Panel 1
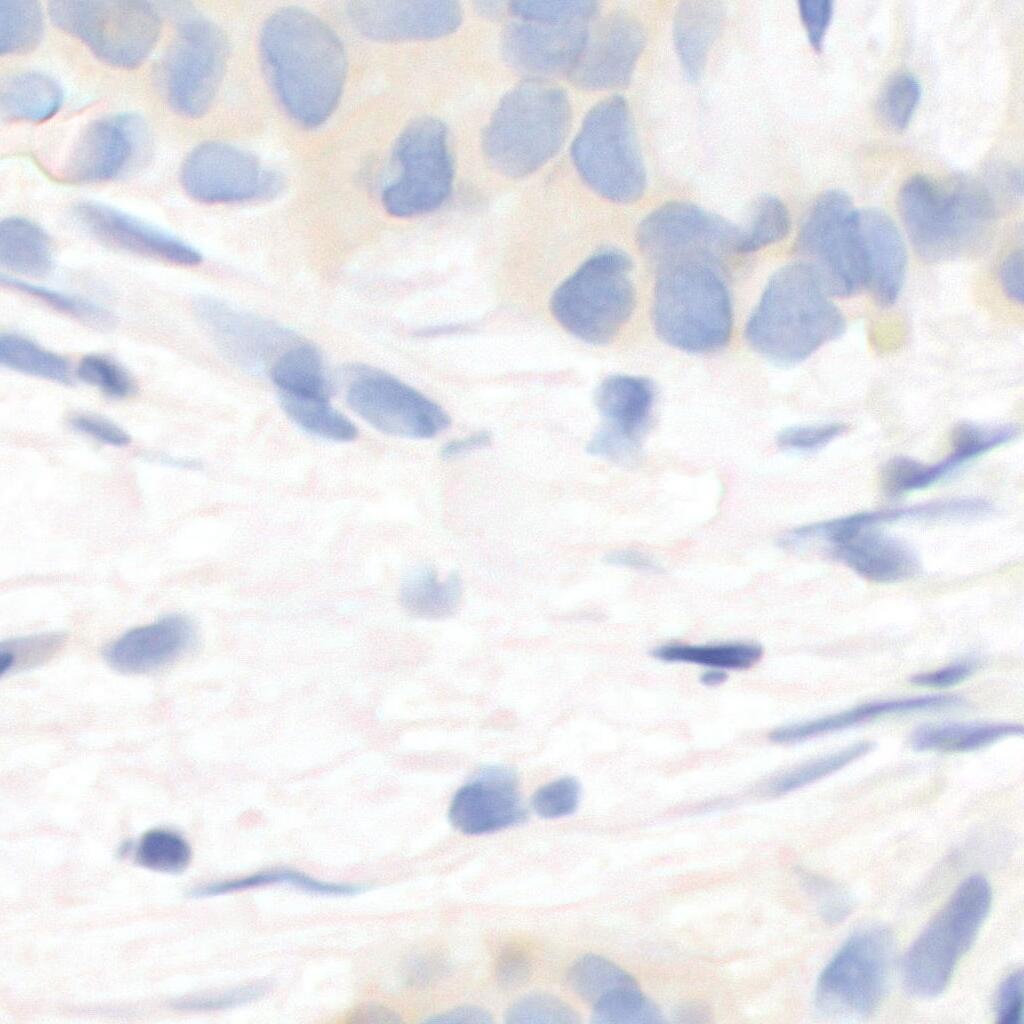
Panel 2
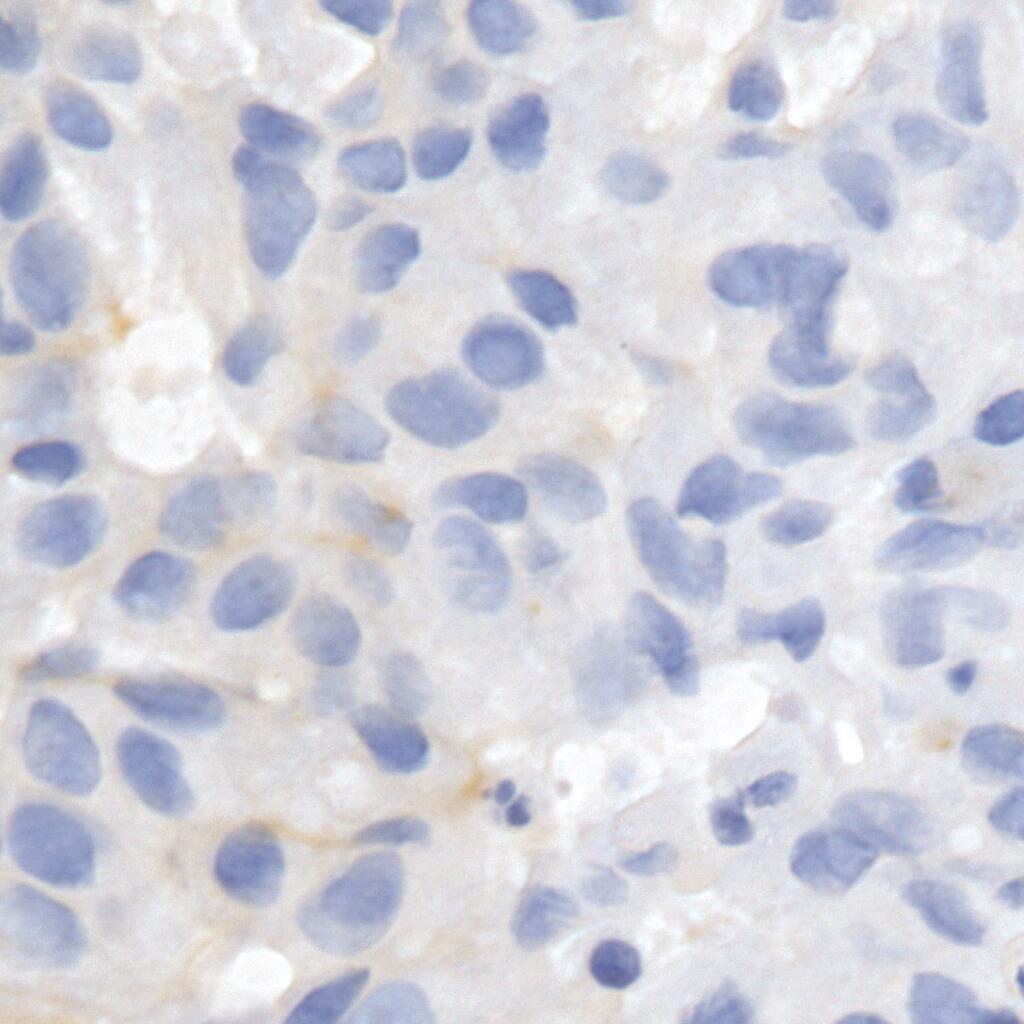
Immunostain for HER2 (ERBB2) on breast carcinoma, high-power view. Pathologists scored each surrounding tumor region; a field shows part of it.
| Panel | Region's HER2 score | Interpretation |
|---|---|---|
| 1 | 0 | negative |
| 2 | 0 | negative |